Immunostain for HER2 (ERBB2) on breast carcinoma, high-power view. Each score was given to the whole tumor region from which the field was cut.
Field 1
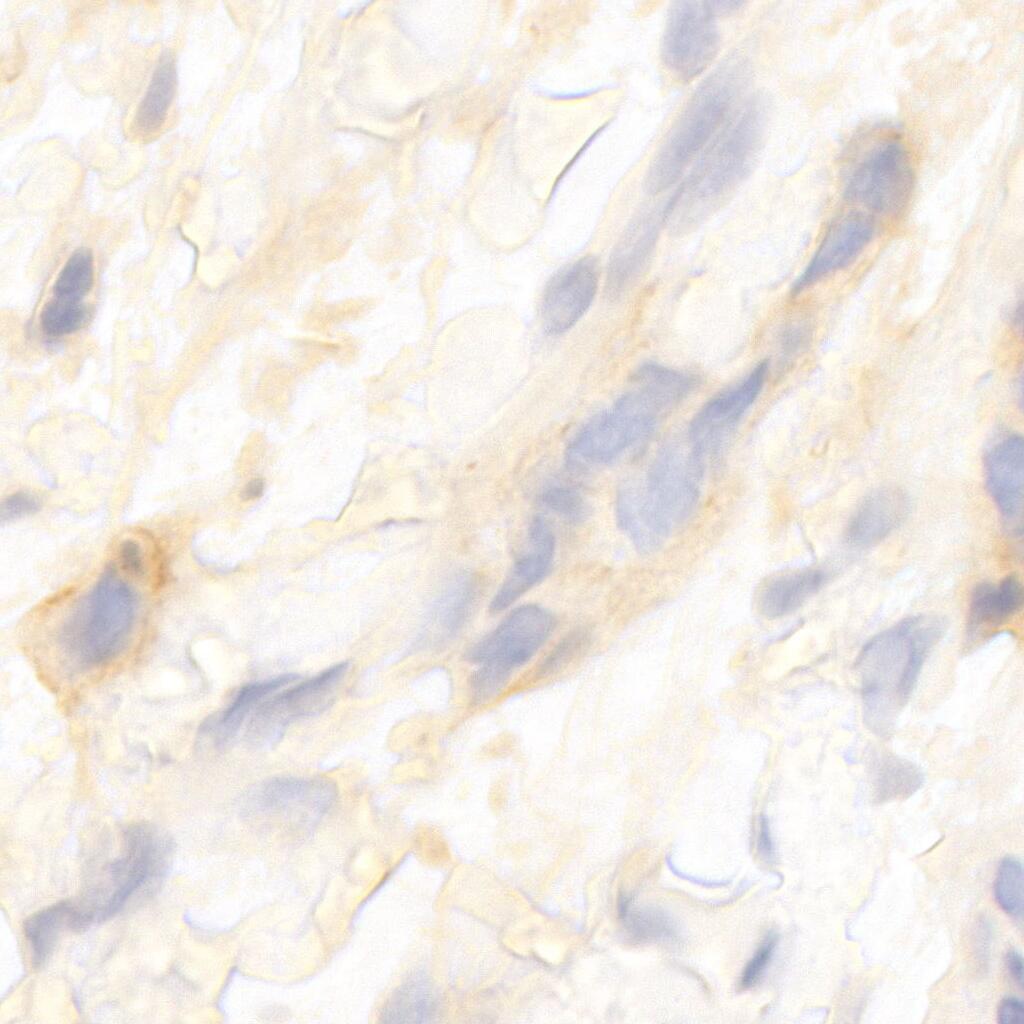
HER2 score of the region: 1+
Interpretation: negative
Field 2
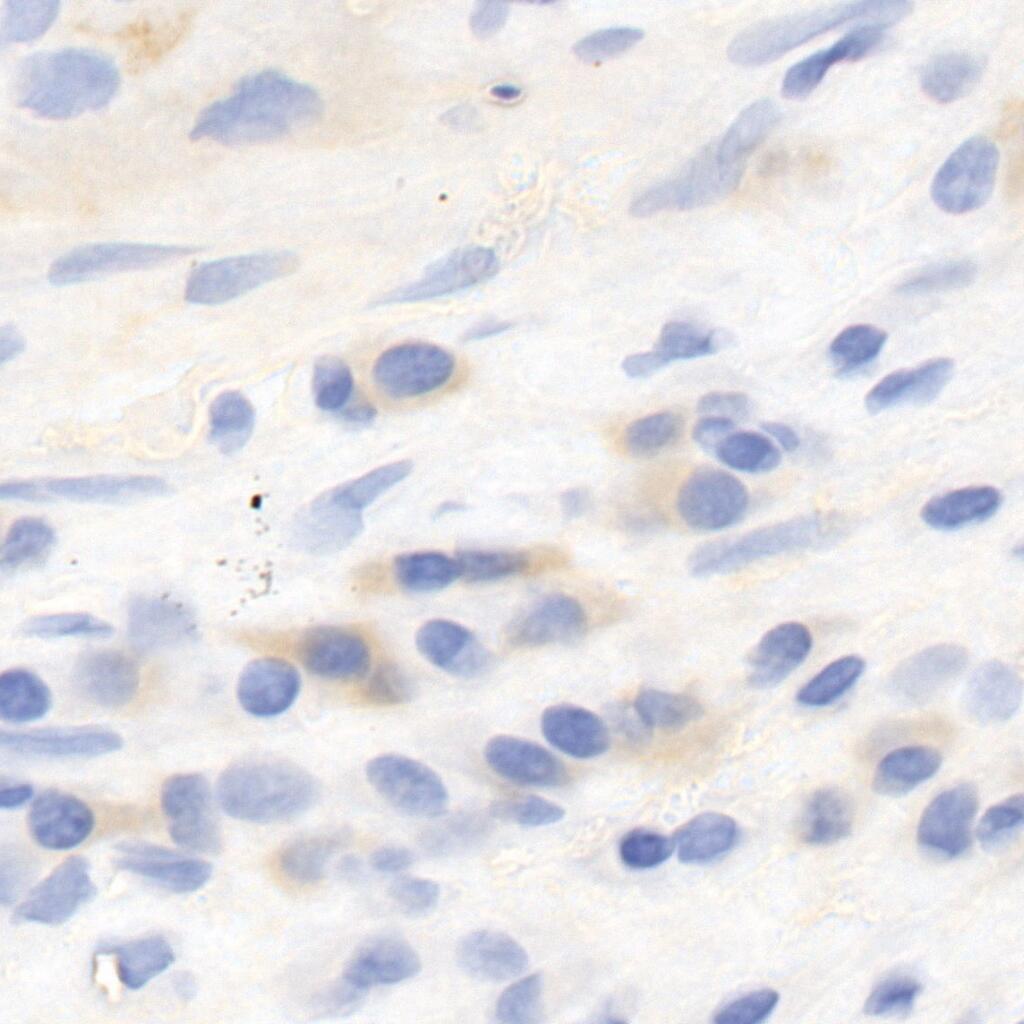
HER2 score of the region: 0
Interpretation: negative